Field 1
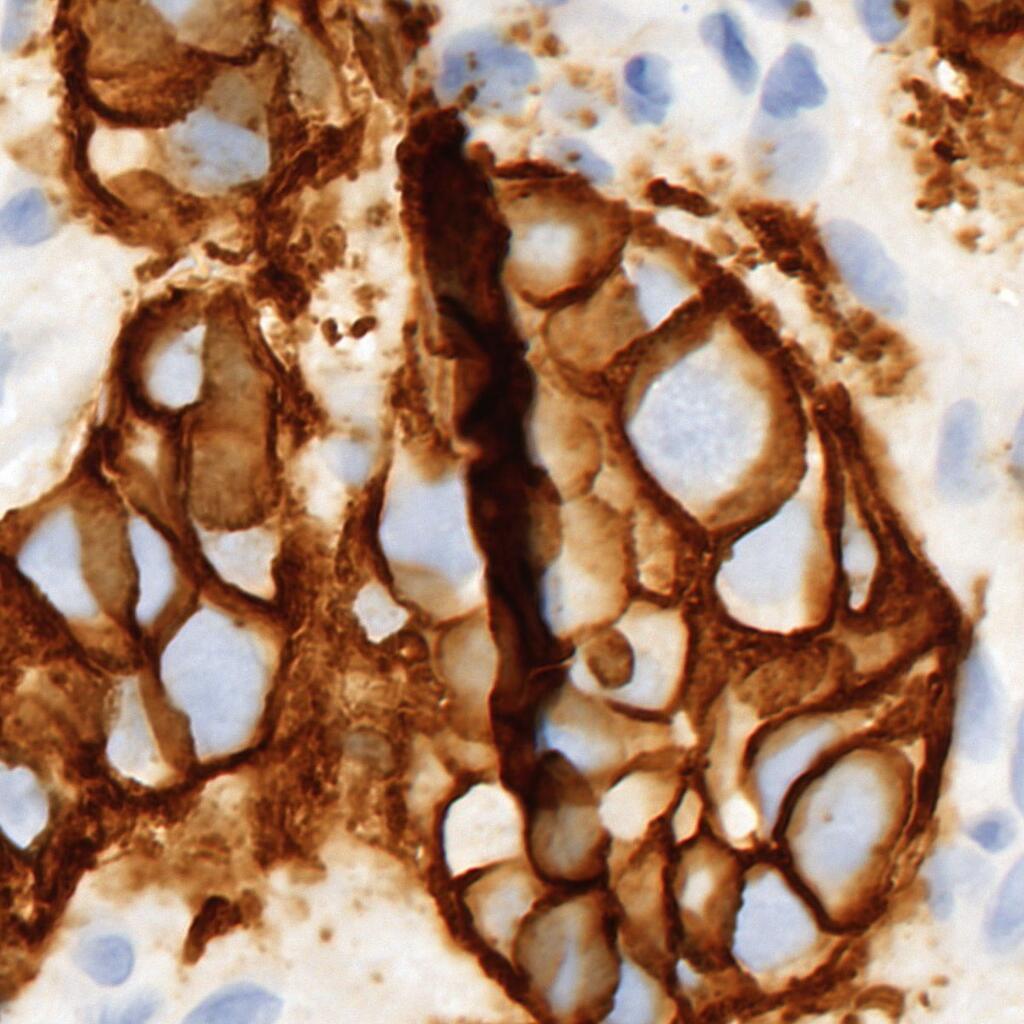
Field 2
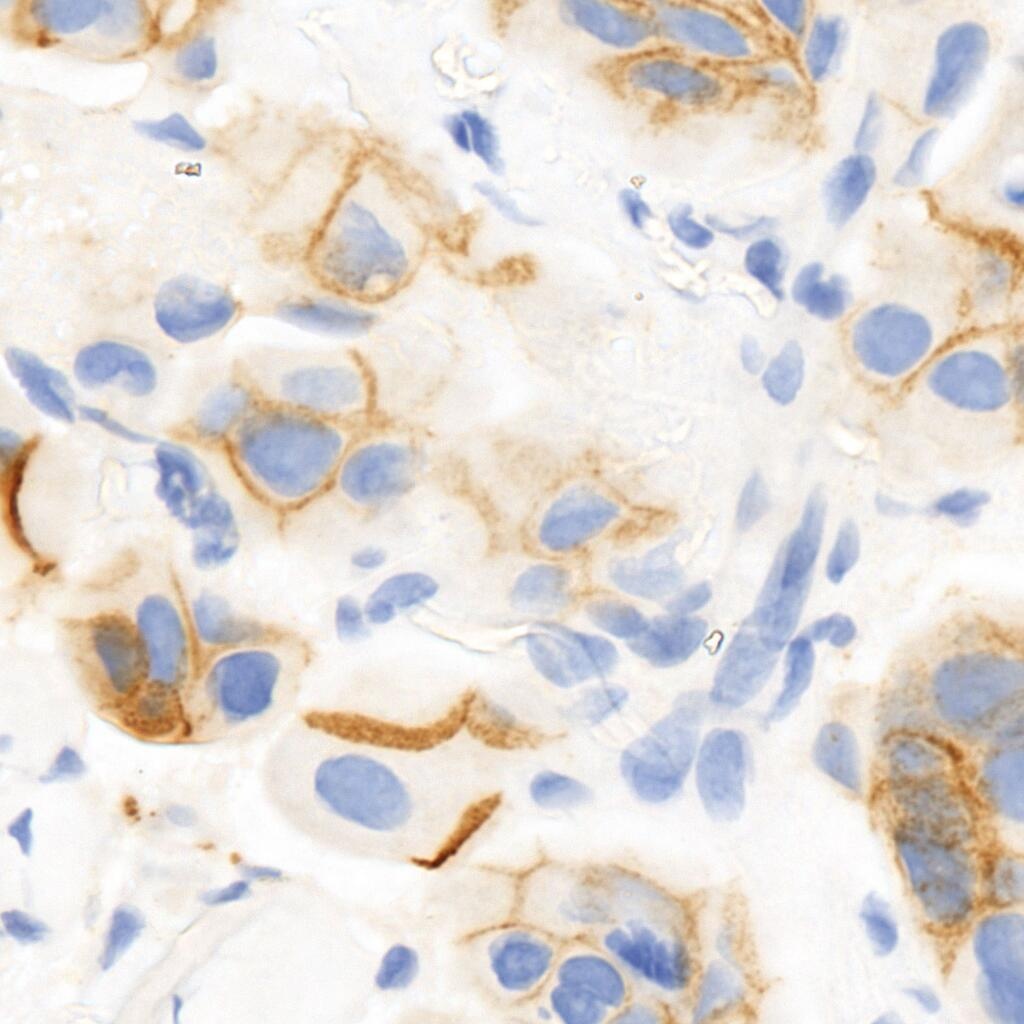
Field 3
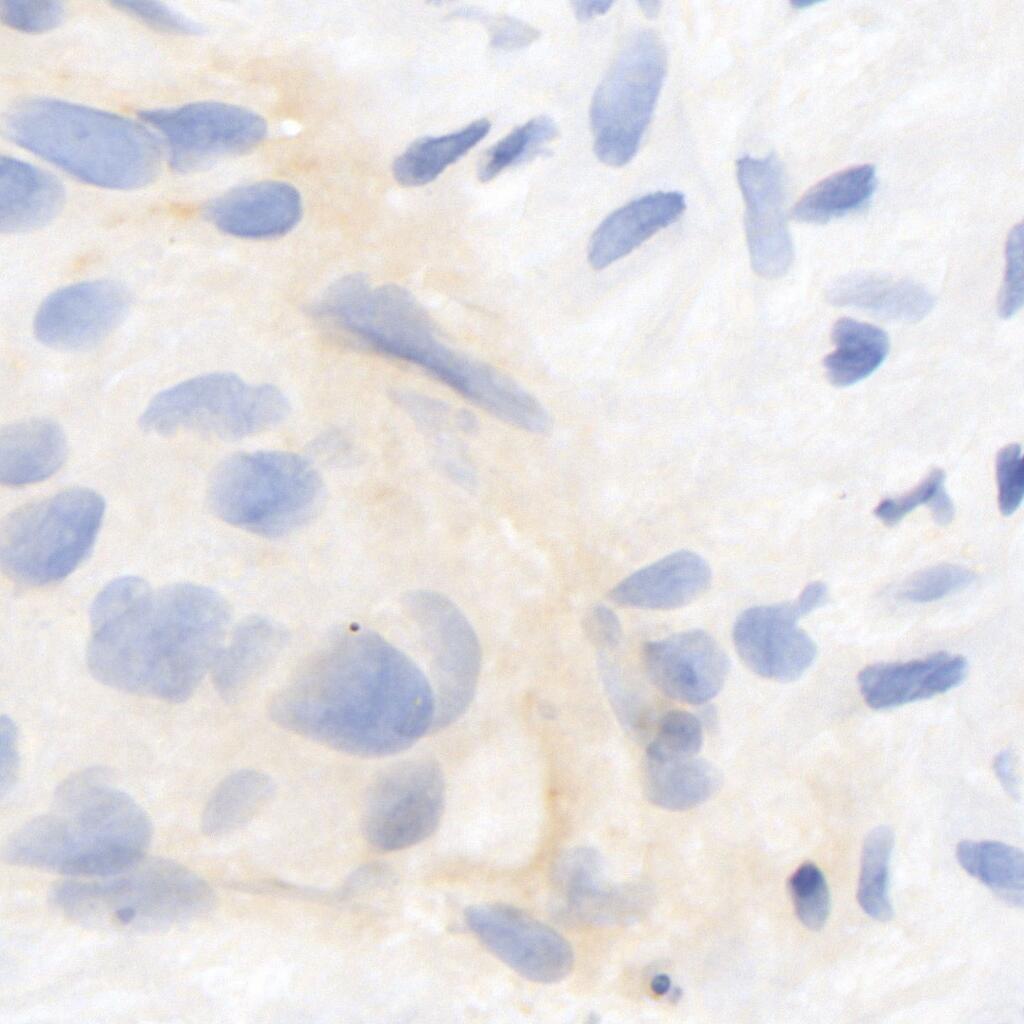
Breast carcinoma, HER2 immunostain.
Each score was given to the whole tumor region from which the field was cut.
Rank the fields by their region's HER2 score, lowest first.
Field 3 (0), Field 2 (2+), Field 1 (3+).
Field 1: positive.
Field 2: equivocal.
Field 3: negative.